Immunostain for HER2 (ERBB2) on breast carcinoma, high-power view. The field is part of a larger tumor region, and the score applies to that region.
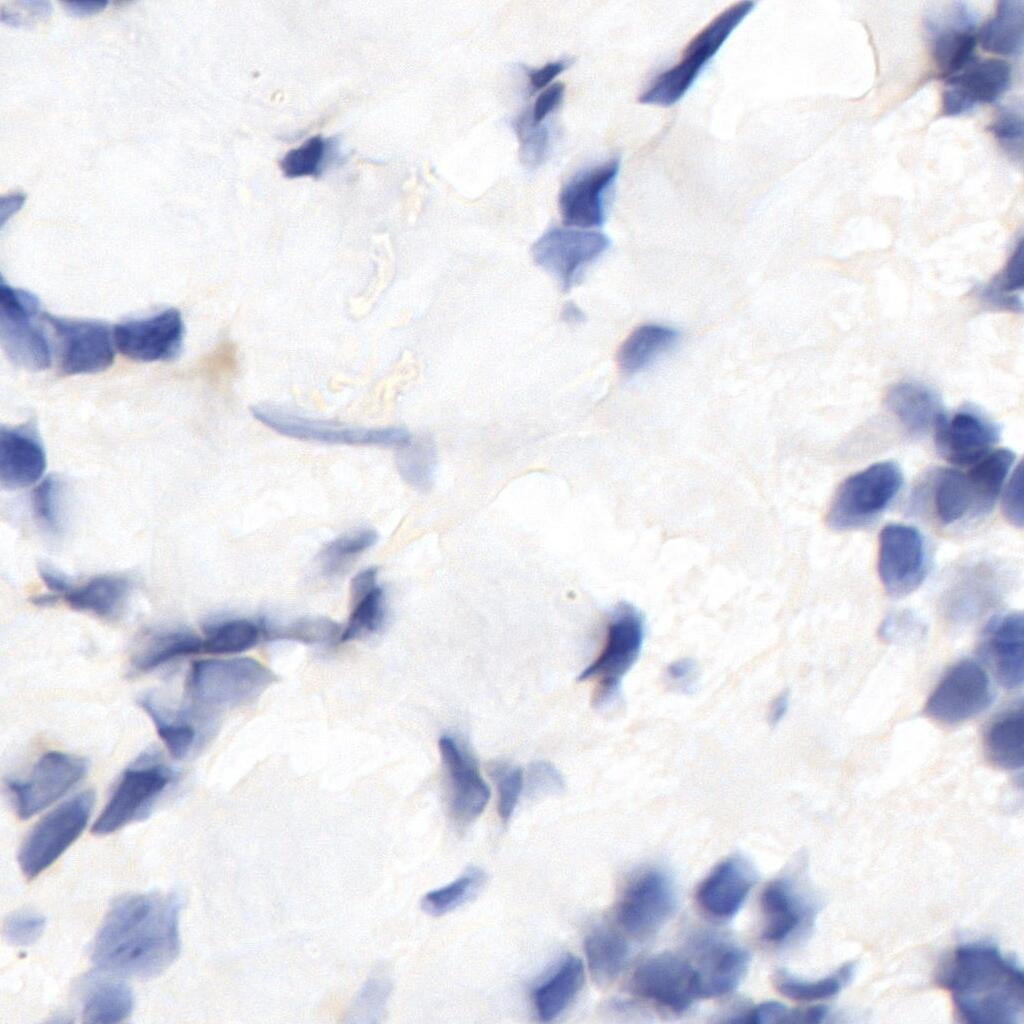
IHC score of the tumor region: 0
Interpretation: negative